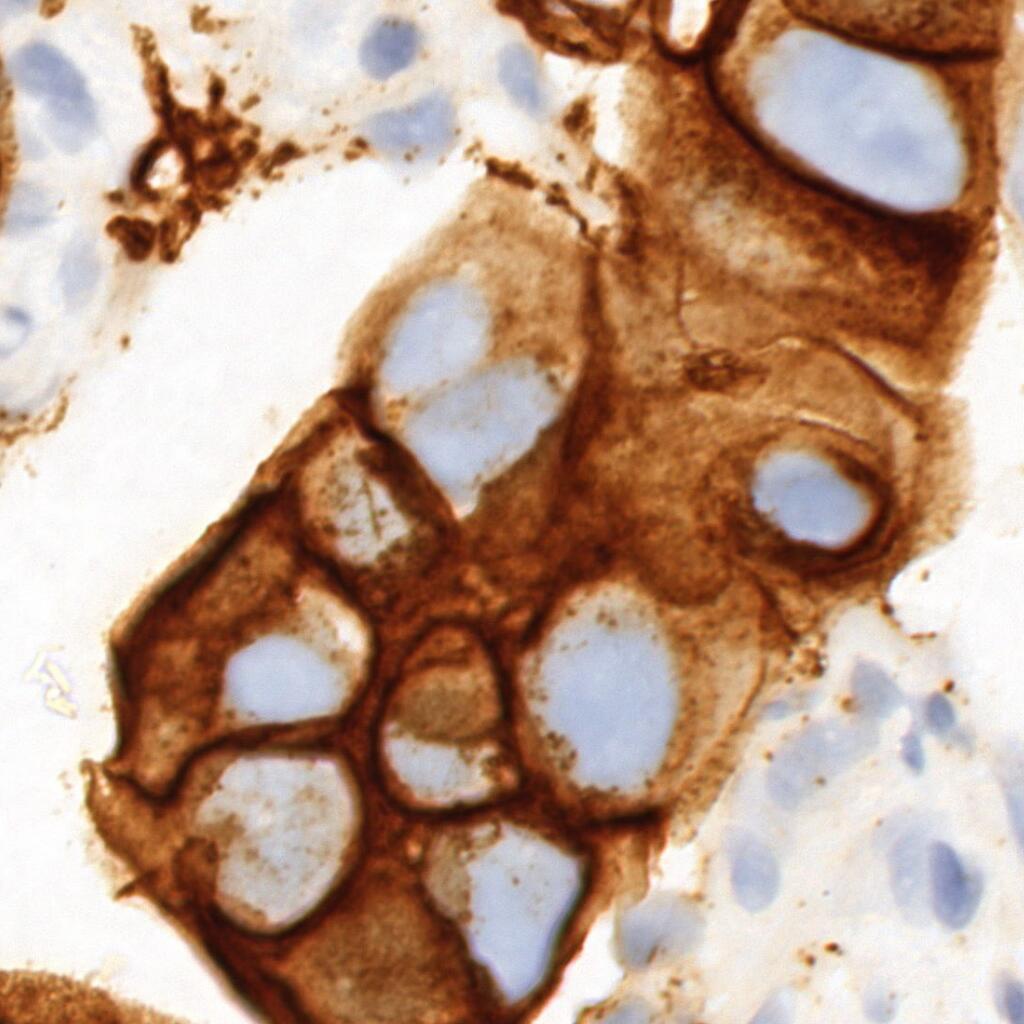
HER2 immunohistochemistry of breast cancer at high magnification.
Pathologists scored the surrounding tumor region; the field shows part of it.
The region scores 3+, a score defined as strong, complete circumferential membrane staining in more than 10% of tumor cells. The result is positive.